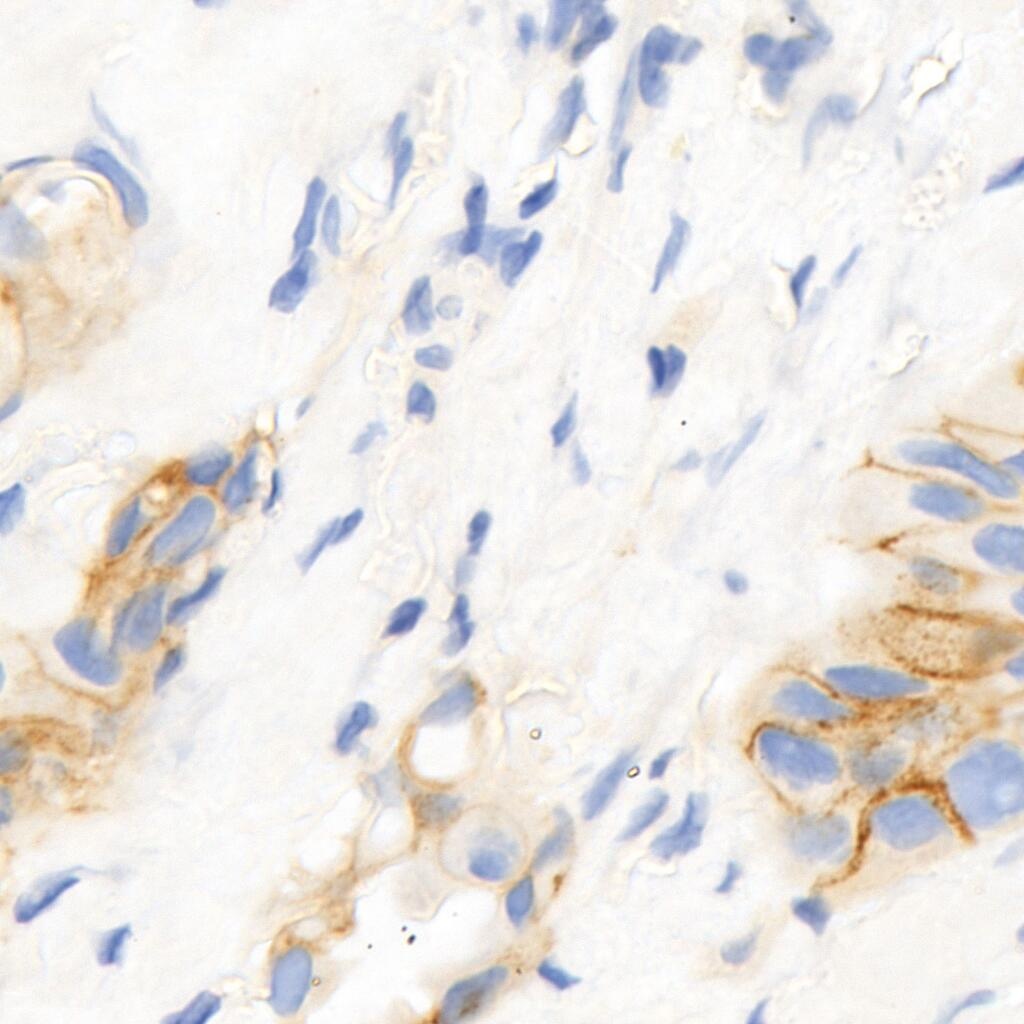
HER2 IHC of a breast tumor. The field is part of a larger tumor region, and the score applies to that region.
{"region_her2_ihc_score": "2+", "interpretation": "equivocal"}